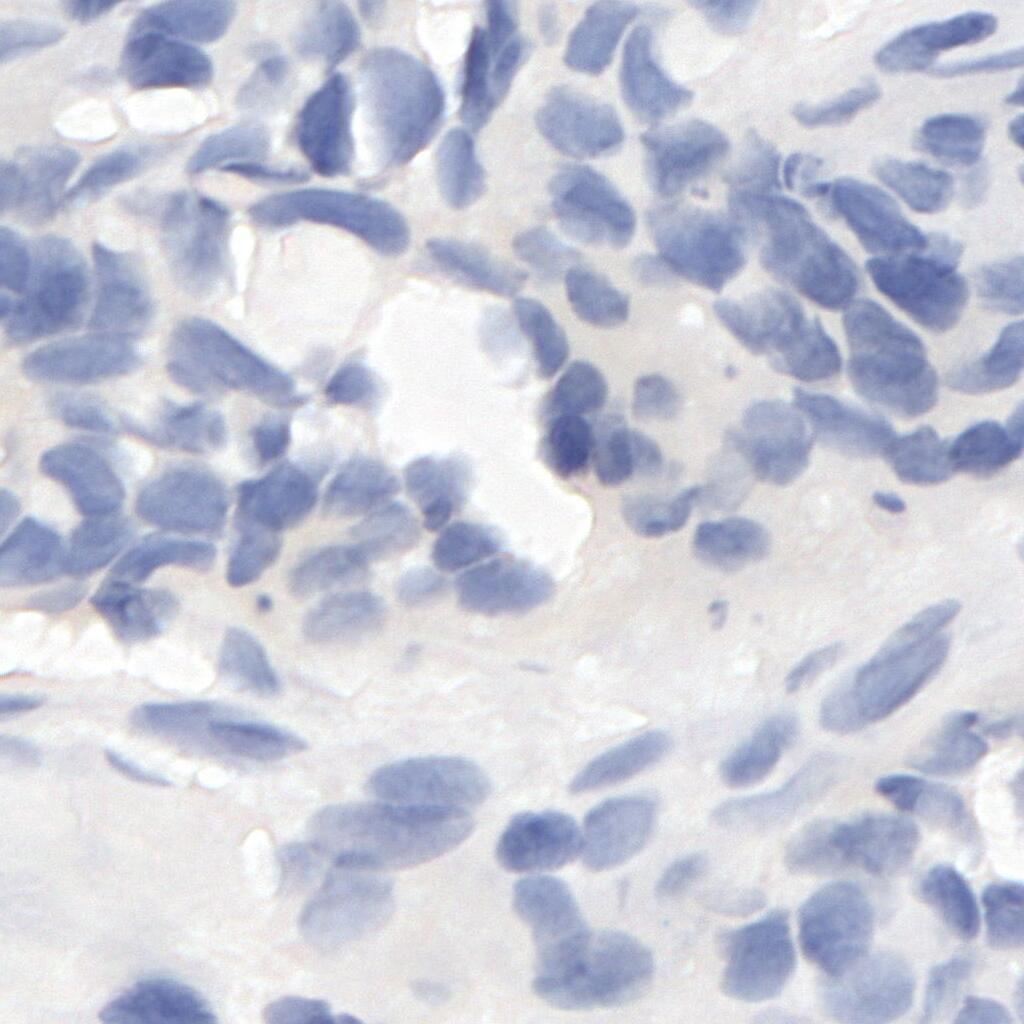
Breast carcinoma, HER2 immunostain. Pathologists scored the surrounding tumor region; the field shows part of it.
IHC score of the tumor region: 0
Interpretation: negative